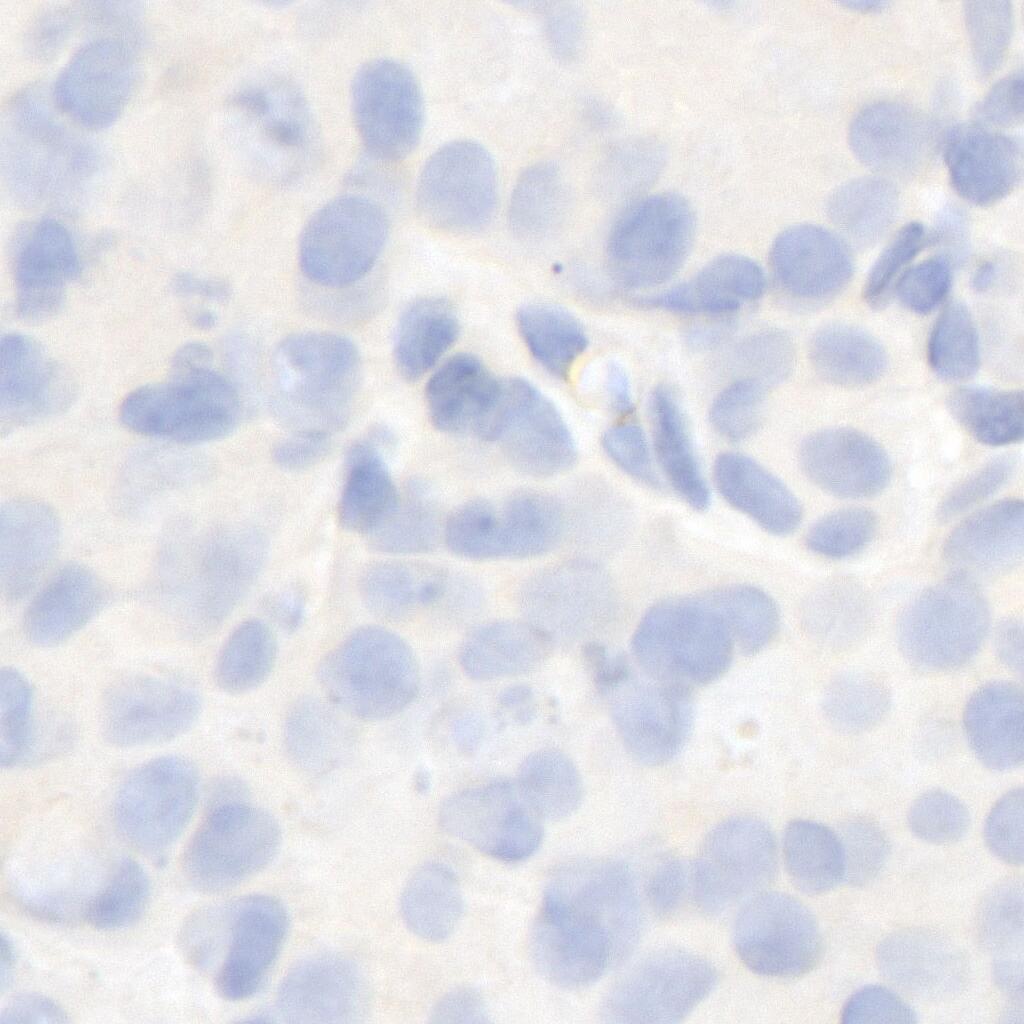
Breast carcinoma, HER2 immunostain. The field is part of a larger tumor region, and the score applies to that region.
HER2 score of the region: 0 (negative).